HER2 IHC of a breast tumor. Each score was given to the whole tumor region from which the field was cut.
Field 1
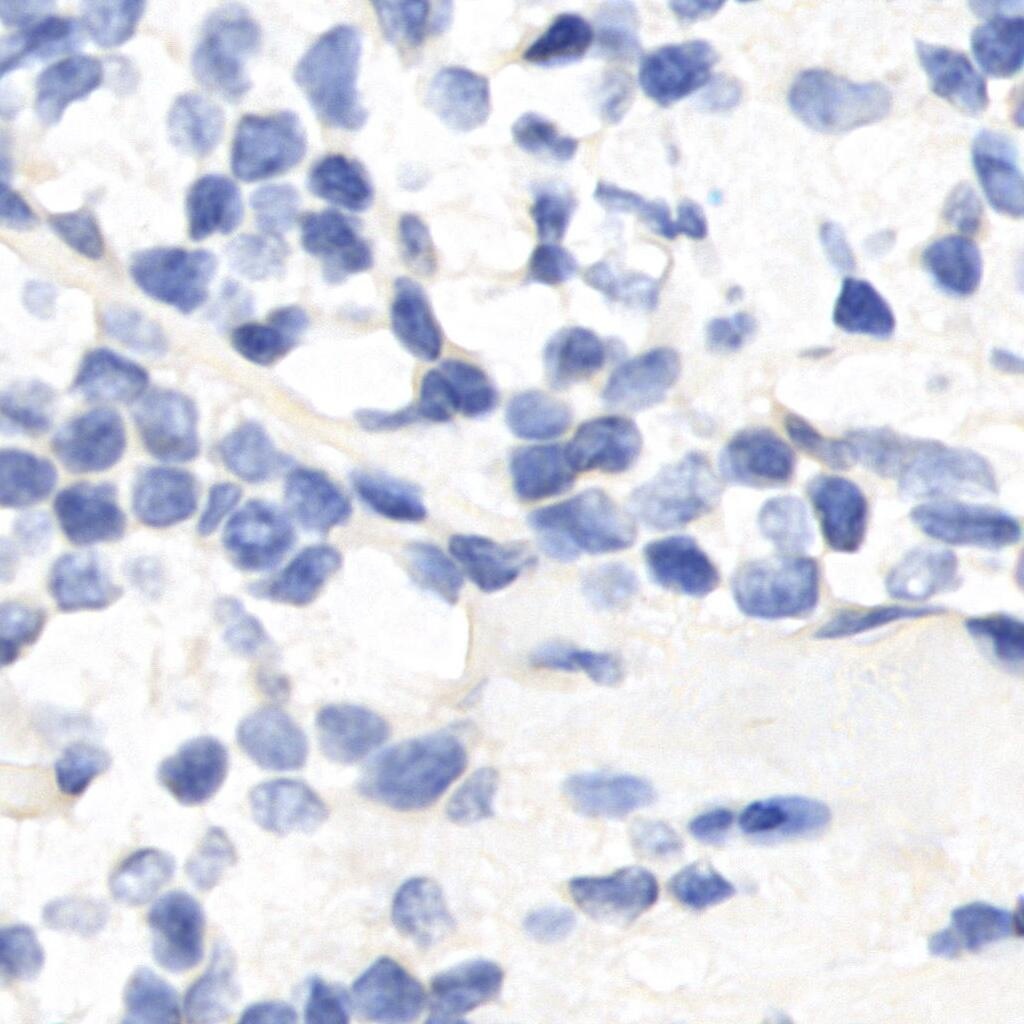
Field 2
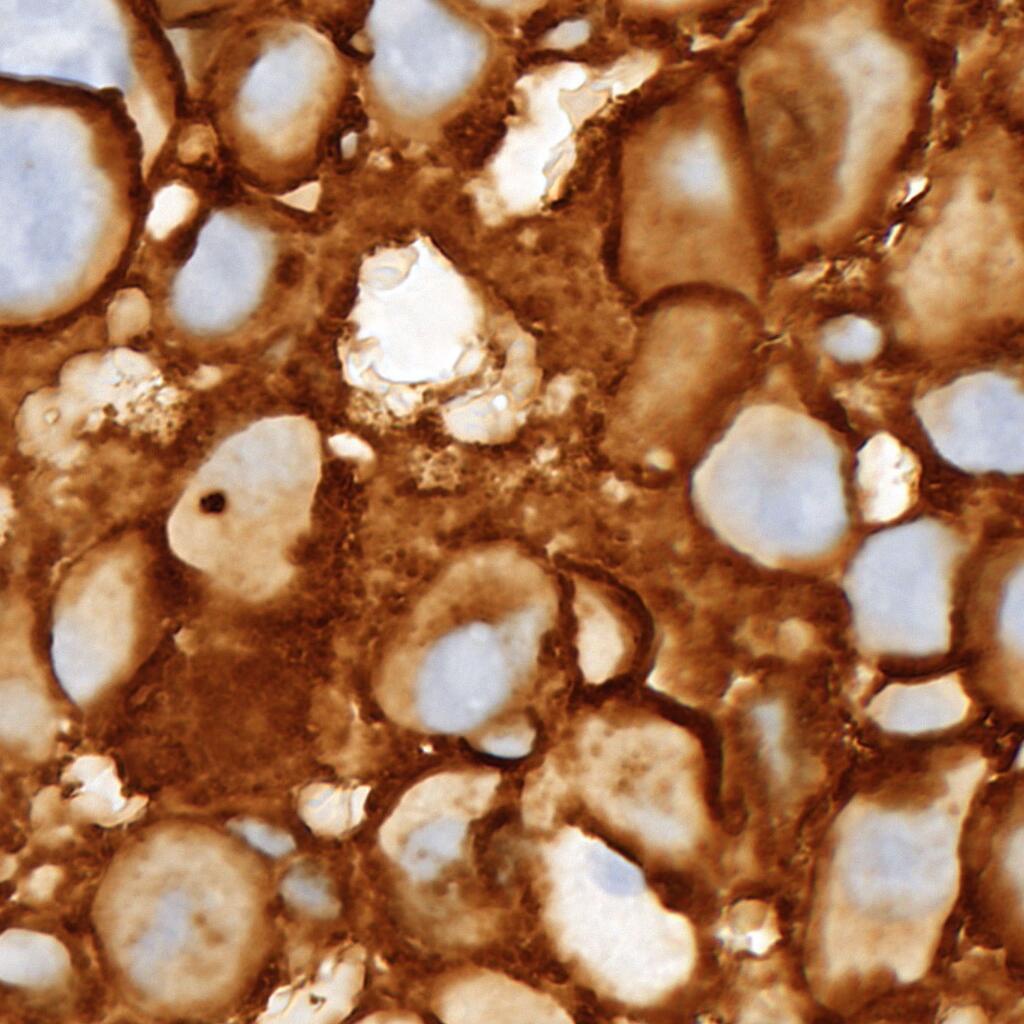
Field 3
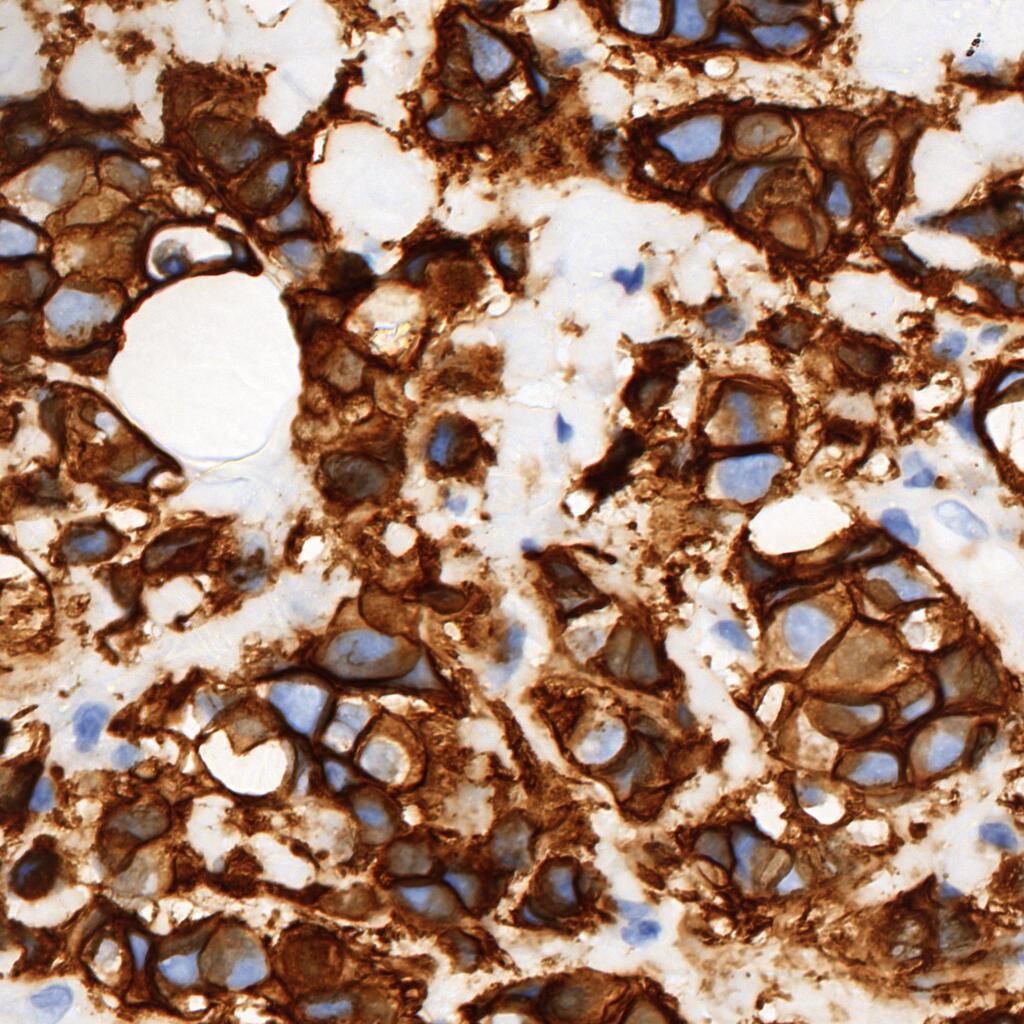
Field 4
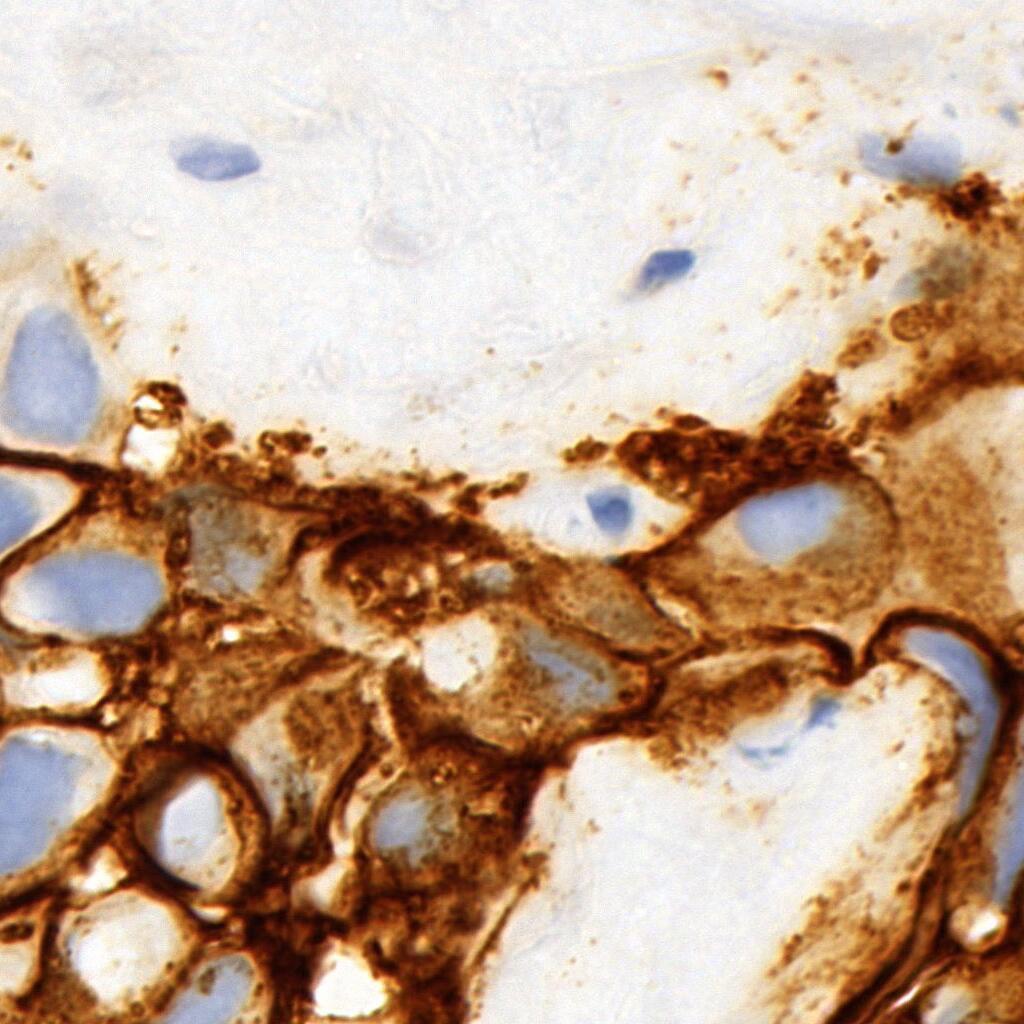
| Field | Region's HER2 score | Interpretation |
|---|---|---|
| 1 | 0 | negative |
| 2 | 3+ | positive |
| 3 | 3+ | positive |
| 4 | 3+ | positive |